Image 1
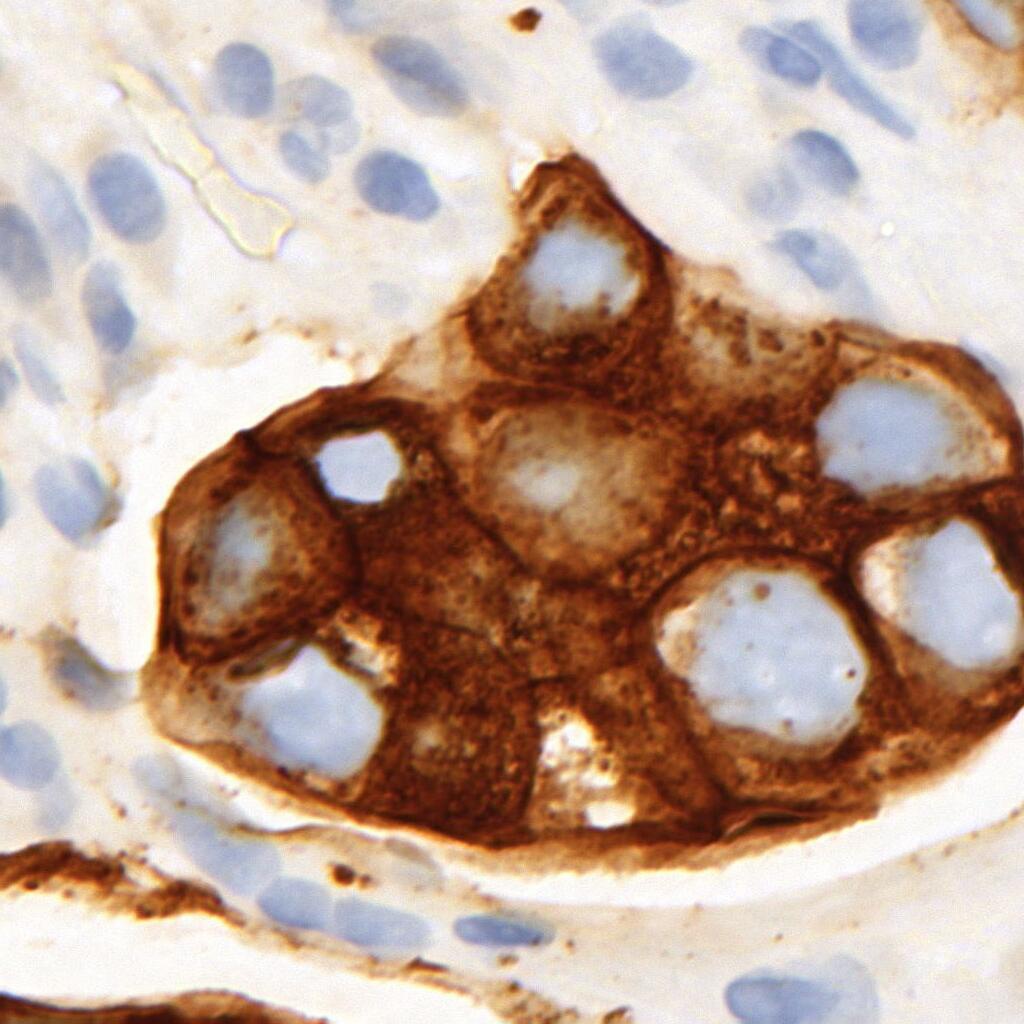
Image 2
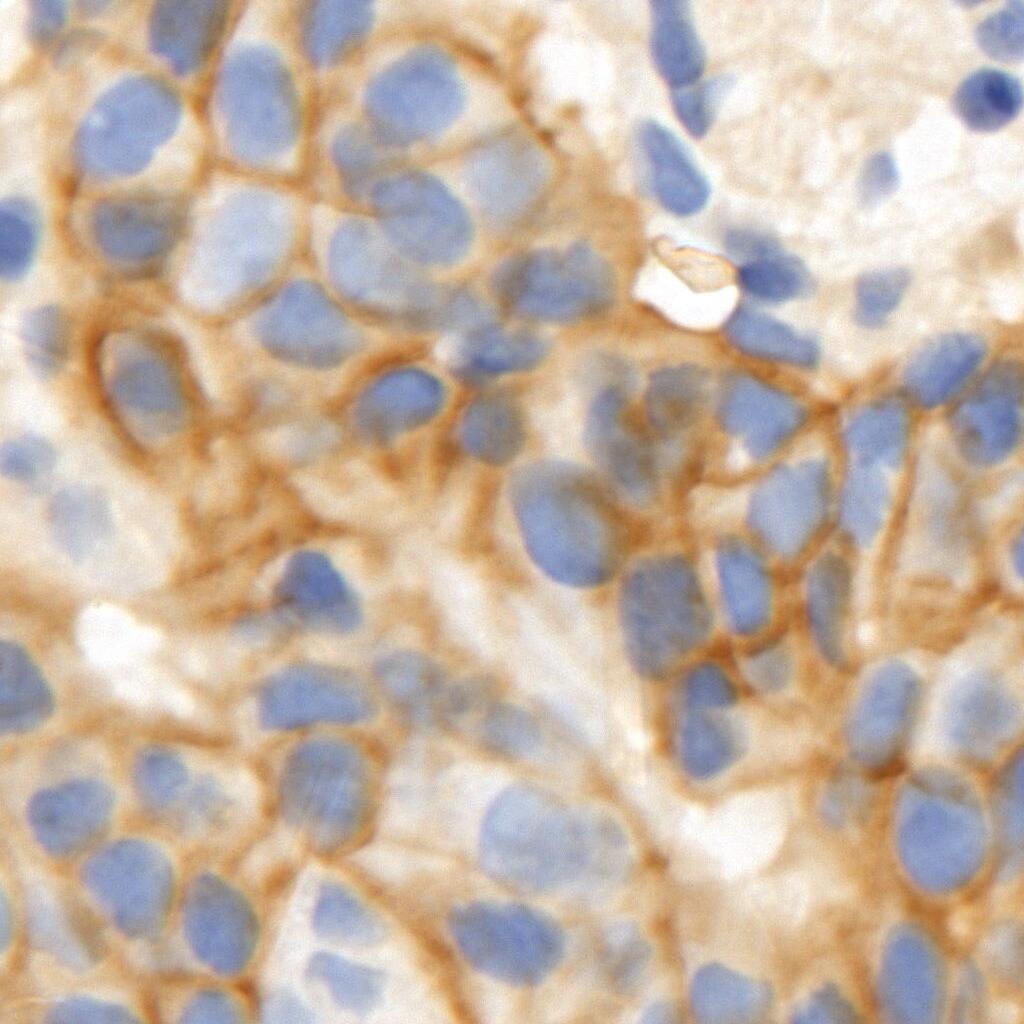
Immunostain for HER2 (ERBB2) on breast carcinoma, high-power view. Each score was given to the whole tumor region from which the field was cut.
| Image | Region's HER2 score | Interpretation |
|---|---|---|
| 1 | 3+ | positive |
| 2 | 2+ | equivocal |